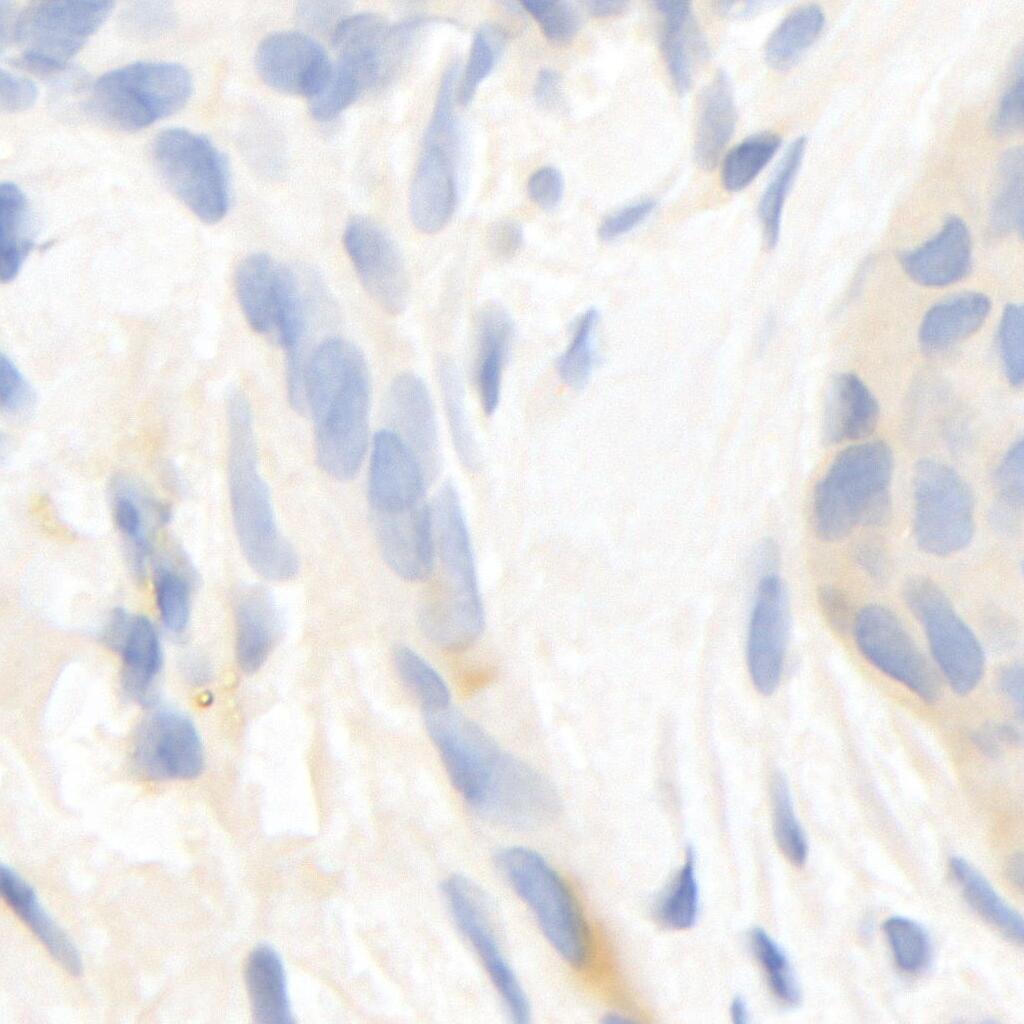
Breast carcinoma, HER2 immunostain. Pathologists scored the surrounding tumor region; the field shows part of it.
Region's HER2 IHC score: 0
Interpretation: negative